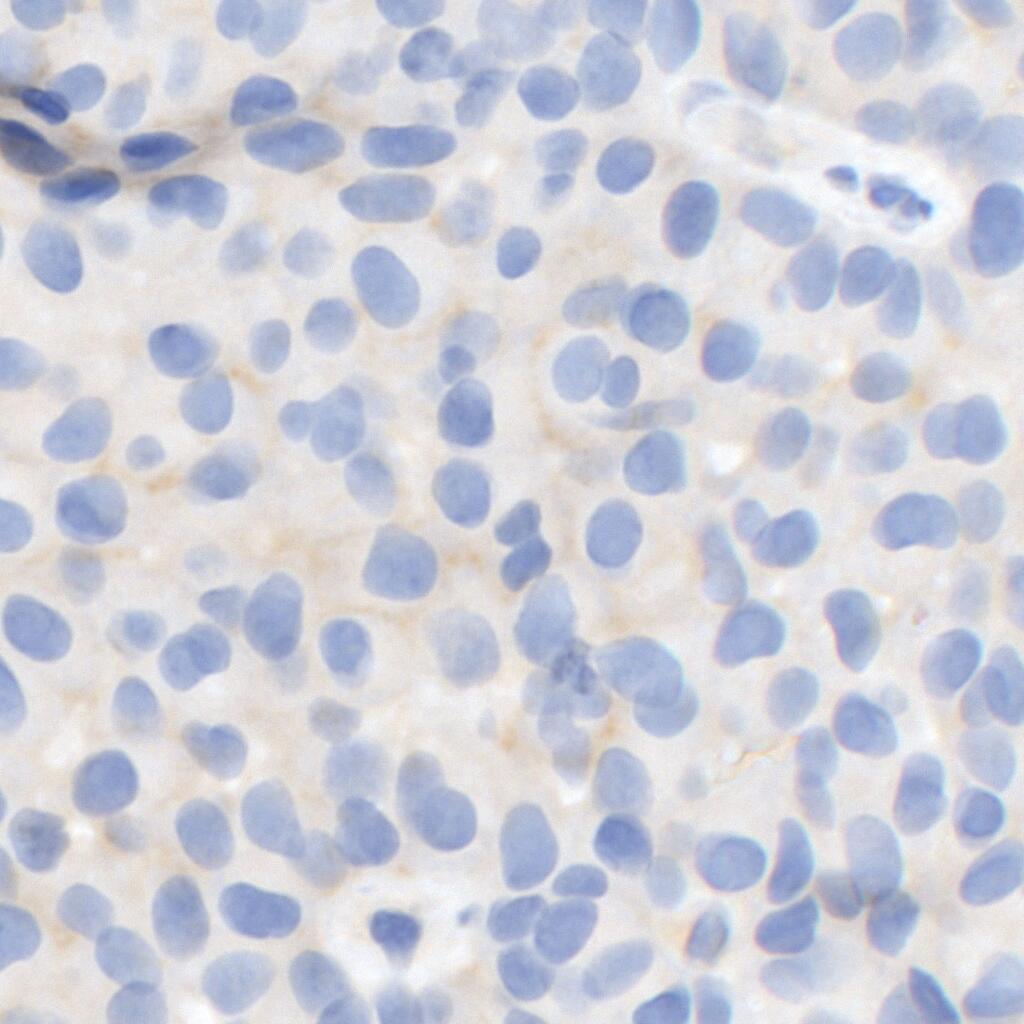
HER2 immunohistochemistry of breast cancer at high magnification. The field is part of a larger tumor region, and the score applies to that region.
IHC score of the tumor region: 0
Interpretation: negative